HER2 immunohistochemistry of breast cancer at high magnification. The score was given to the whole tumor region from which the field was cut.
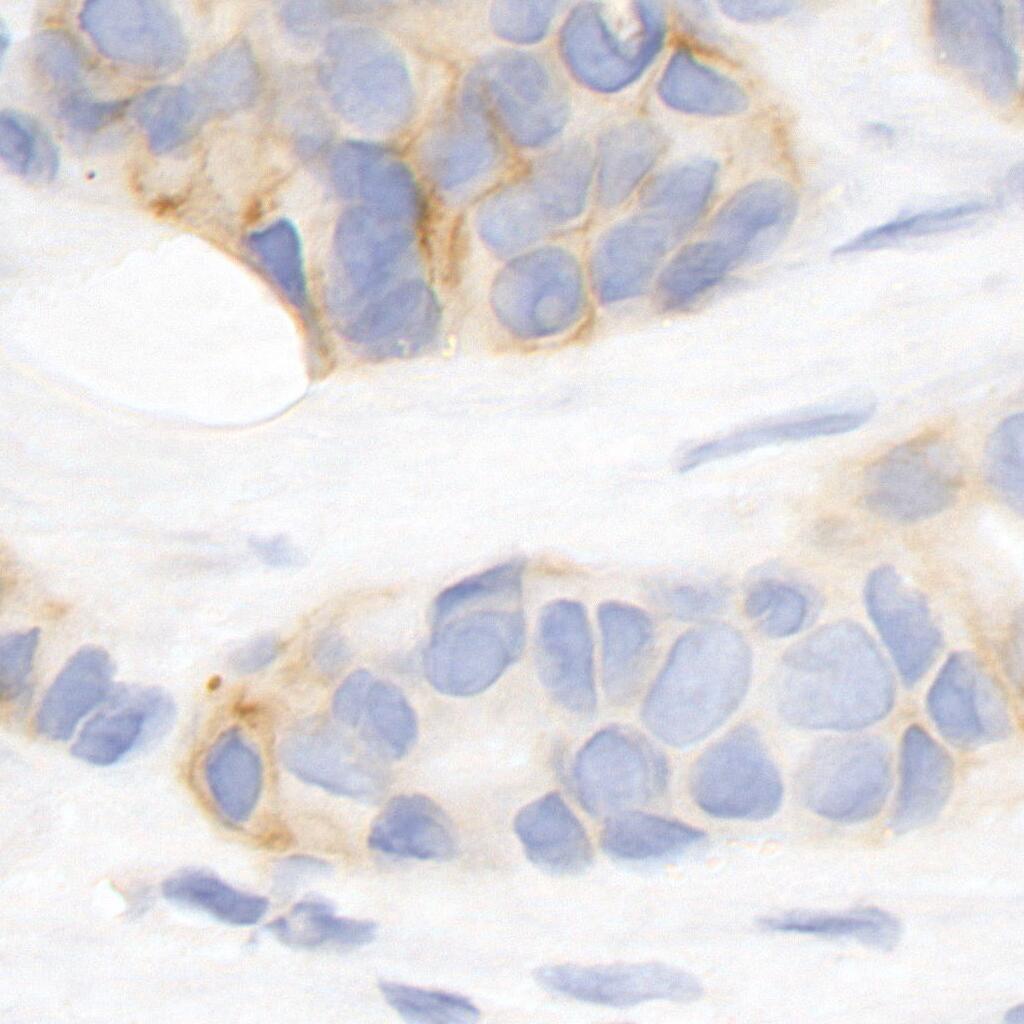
The region scores 1+, a score defined as faint or weak, incomplete membrane staining. The result is negative.